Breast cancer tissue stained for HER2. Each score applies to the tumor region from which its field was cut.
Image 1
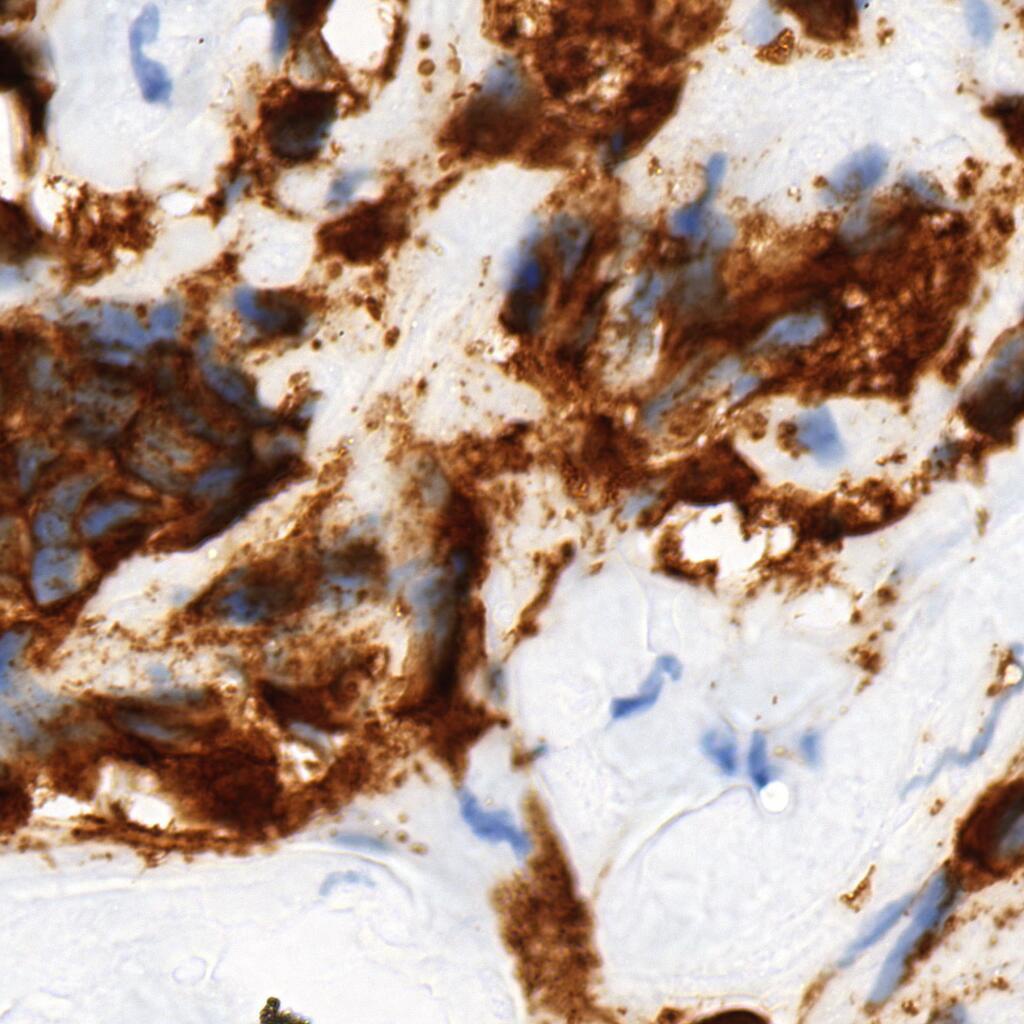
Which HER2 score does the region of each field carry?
IHC score of the tumor region: 3+, positive.
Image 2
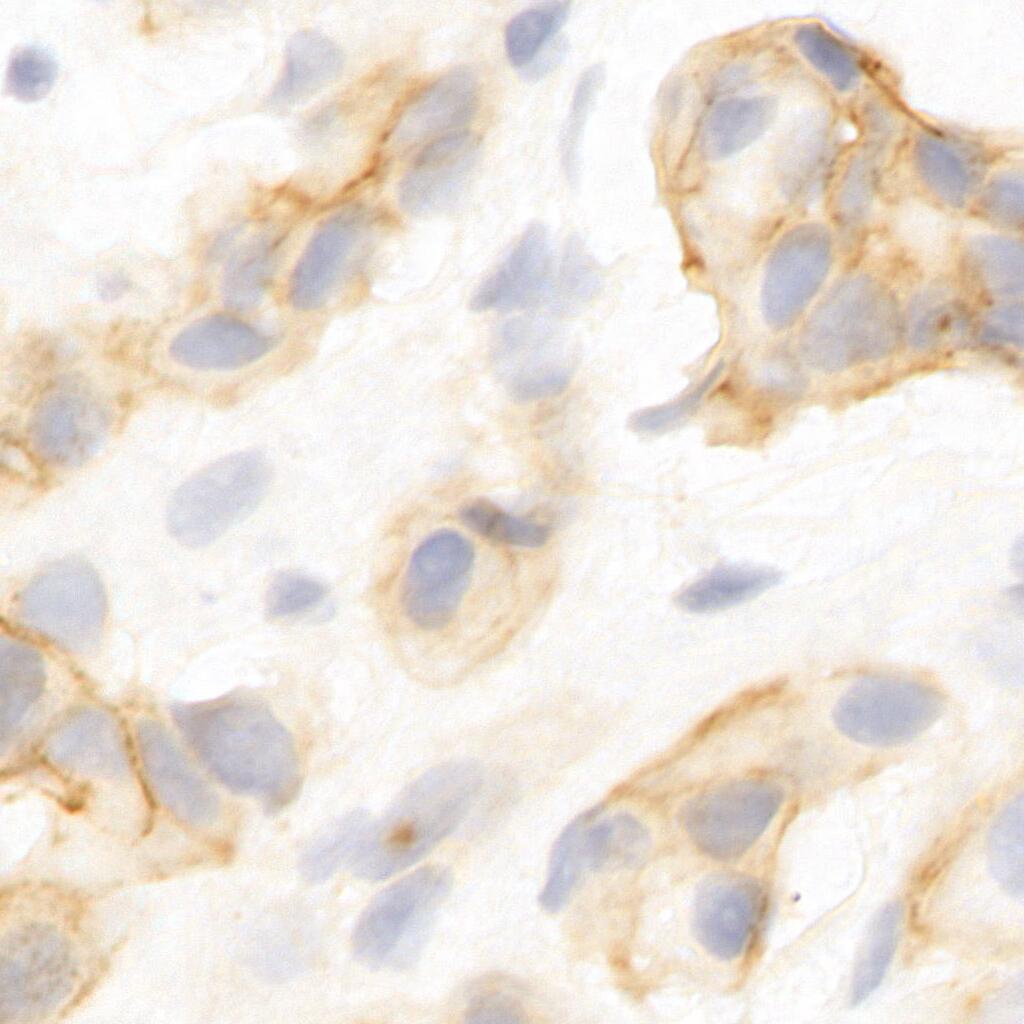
HER2 score of the region: 1+ (negative).
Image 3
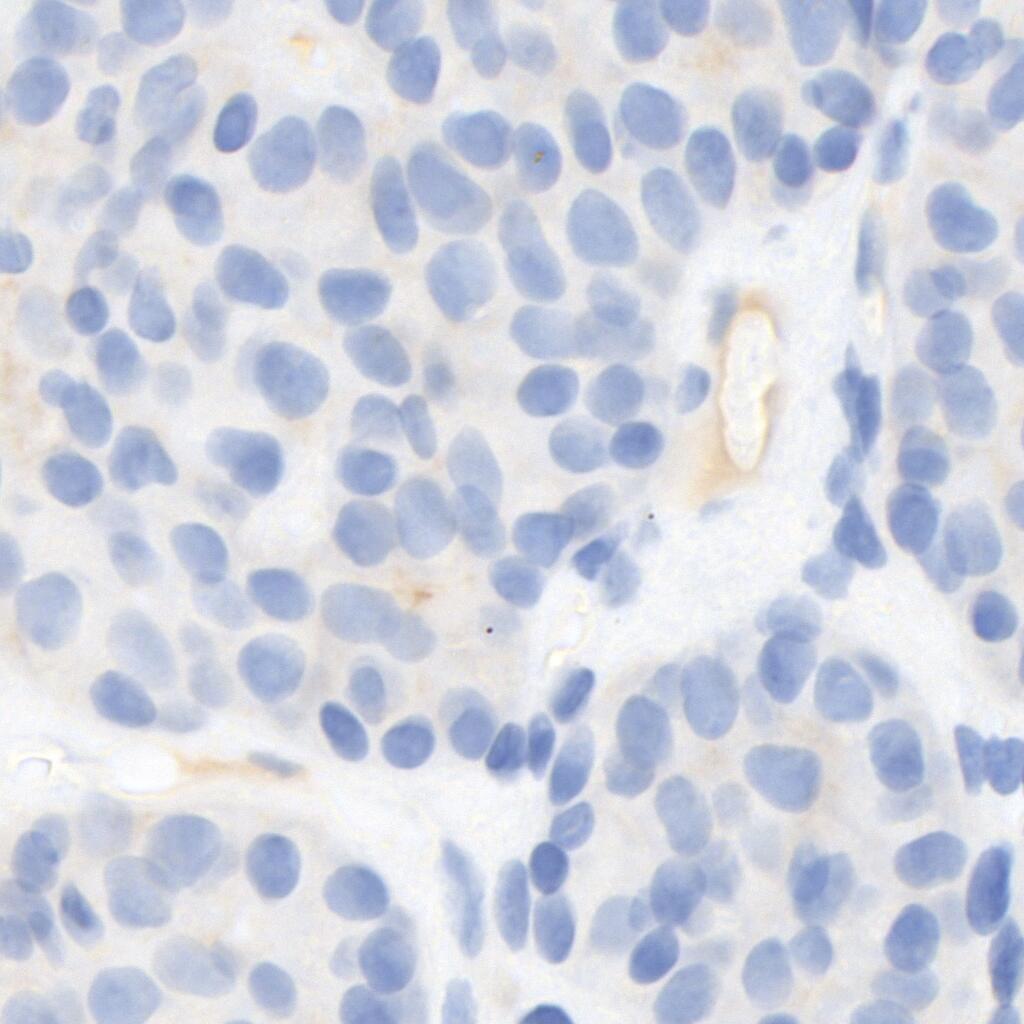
IHC score of the tumor region: 0 (negative).